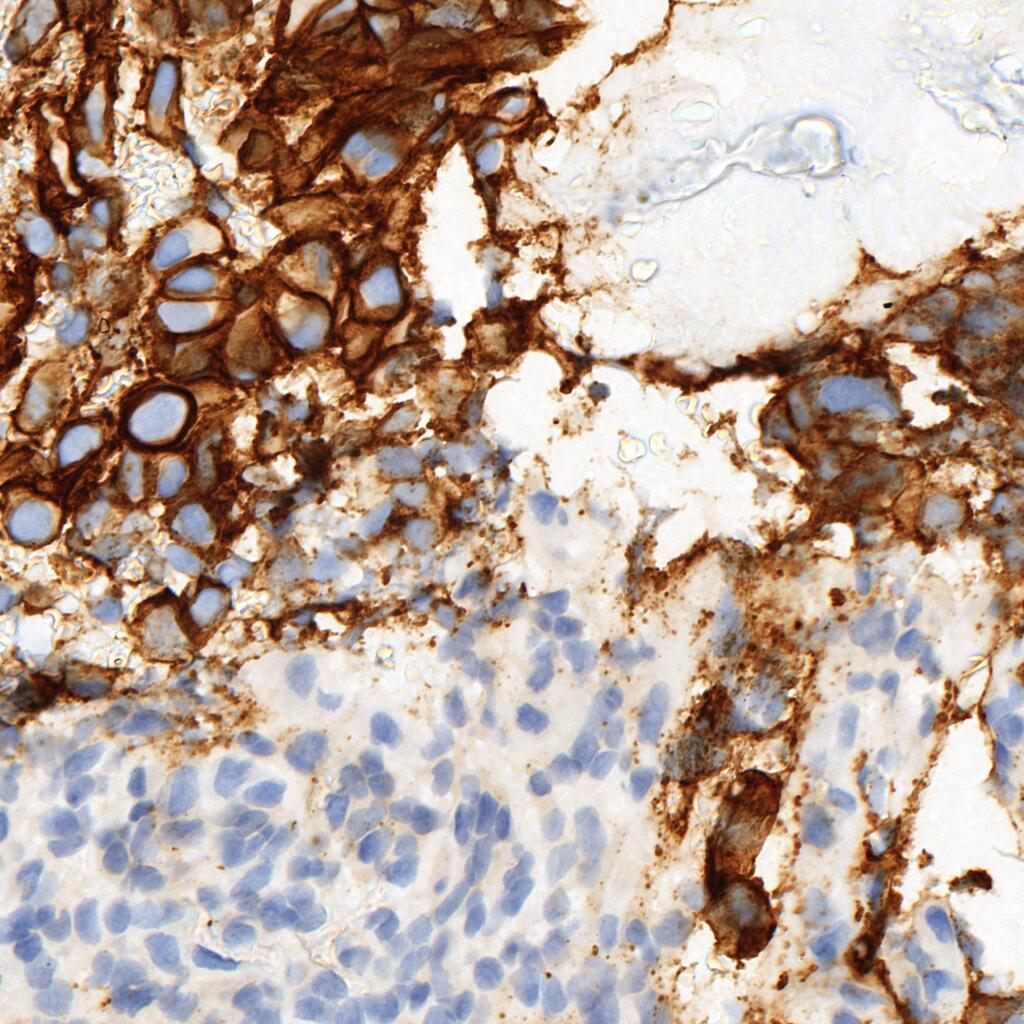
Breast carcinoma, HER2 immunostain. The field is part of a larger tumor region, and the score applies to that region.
IHC score of the tumor region: 3+
Interpretation: positive